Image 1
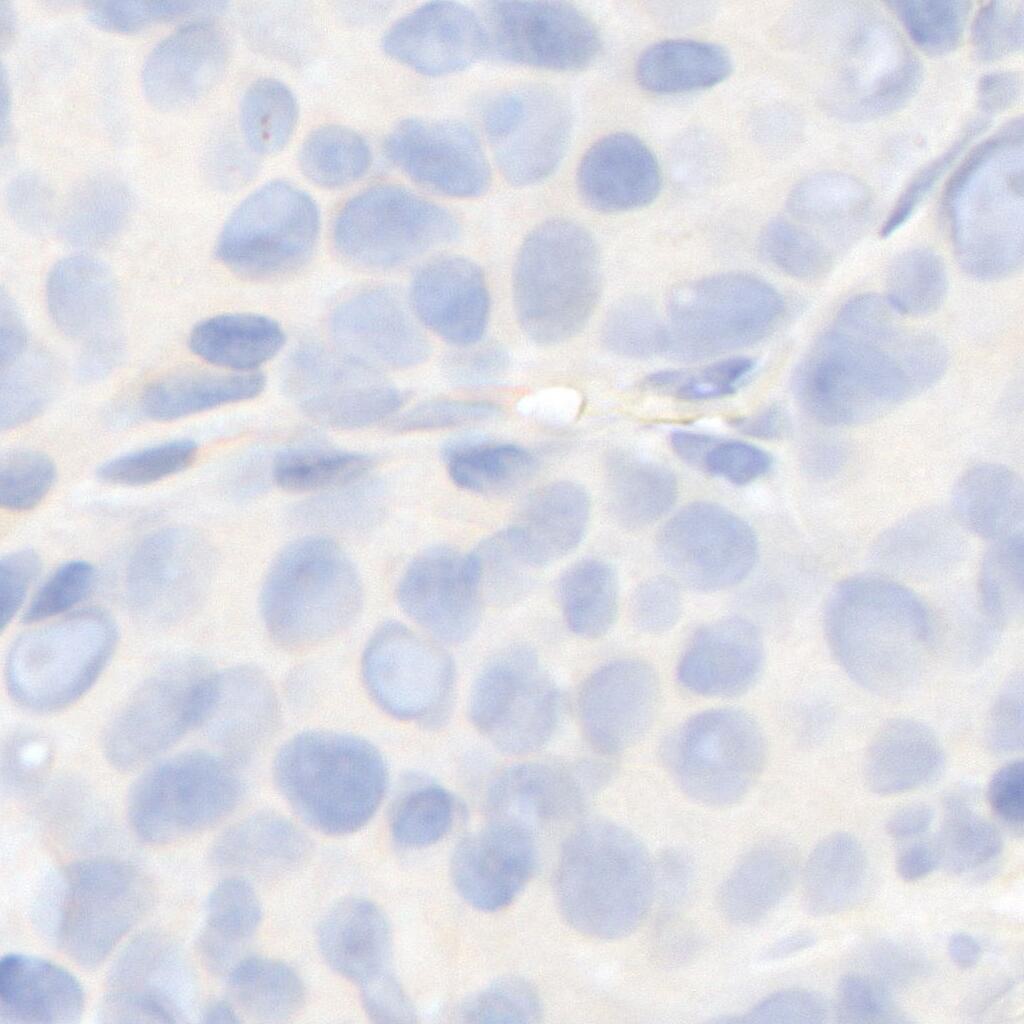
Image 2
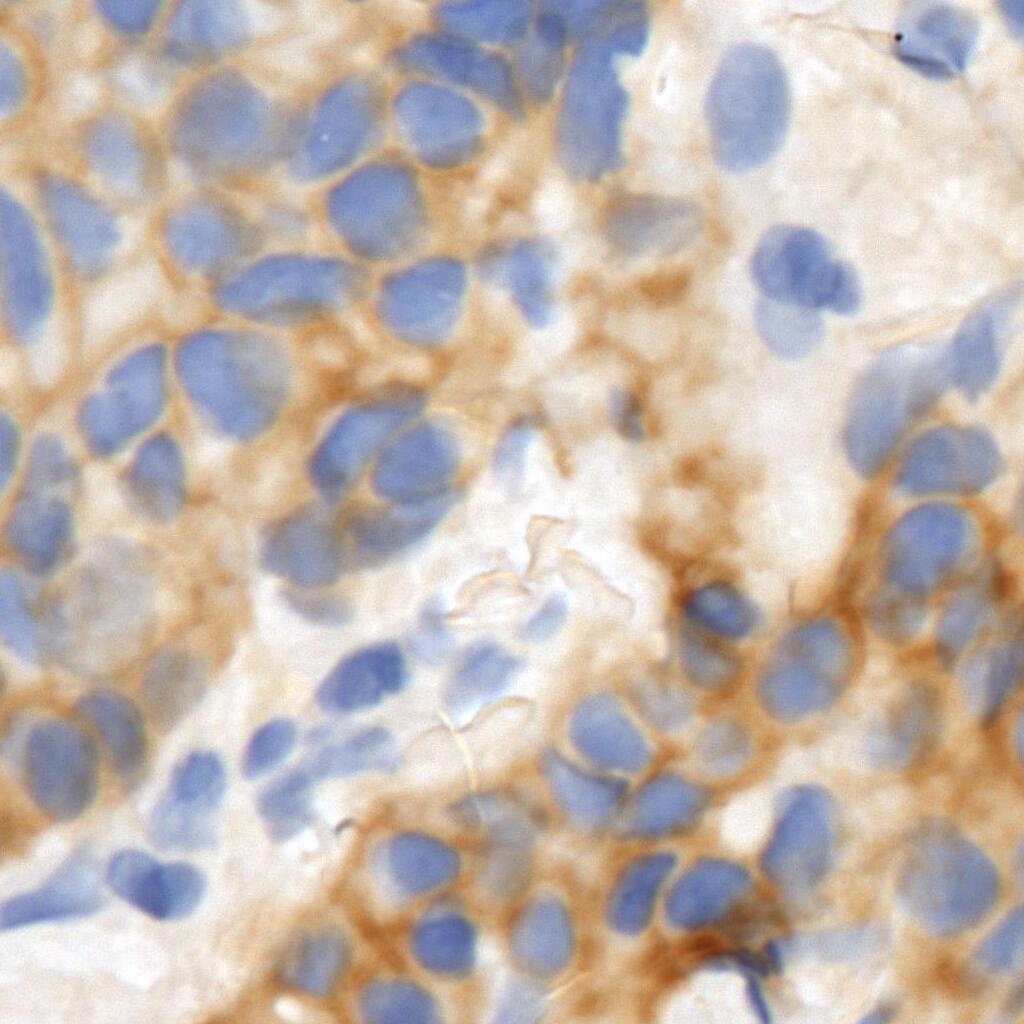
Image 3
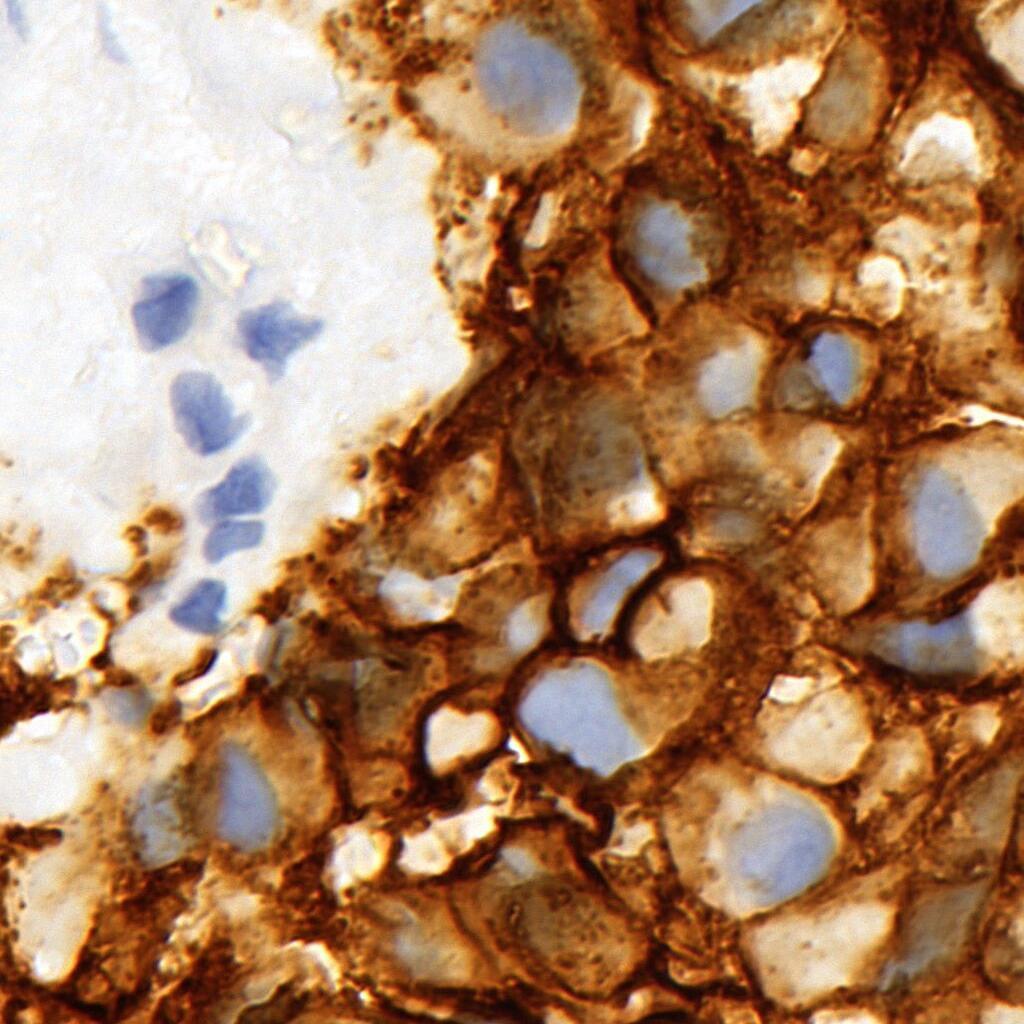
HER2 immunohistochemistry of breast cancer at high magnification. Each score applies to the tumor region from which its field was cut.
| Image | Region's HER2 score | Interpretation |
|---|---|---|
| 1 | 0 | negative |
| 2 | 2+ | equivocal |
| 3 | 3+ | positive |